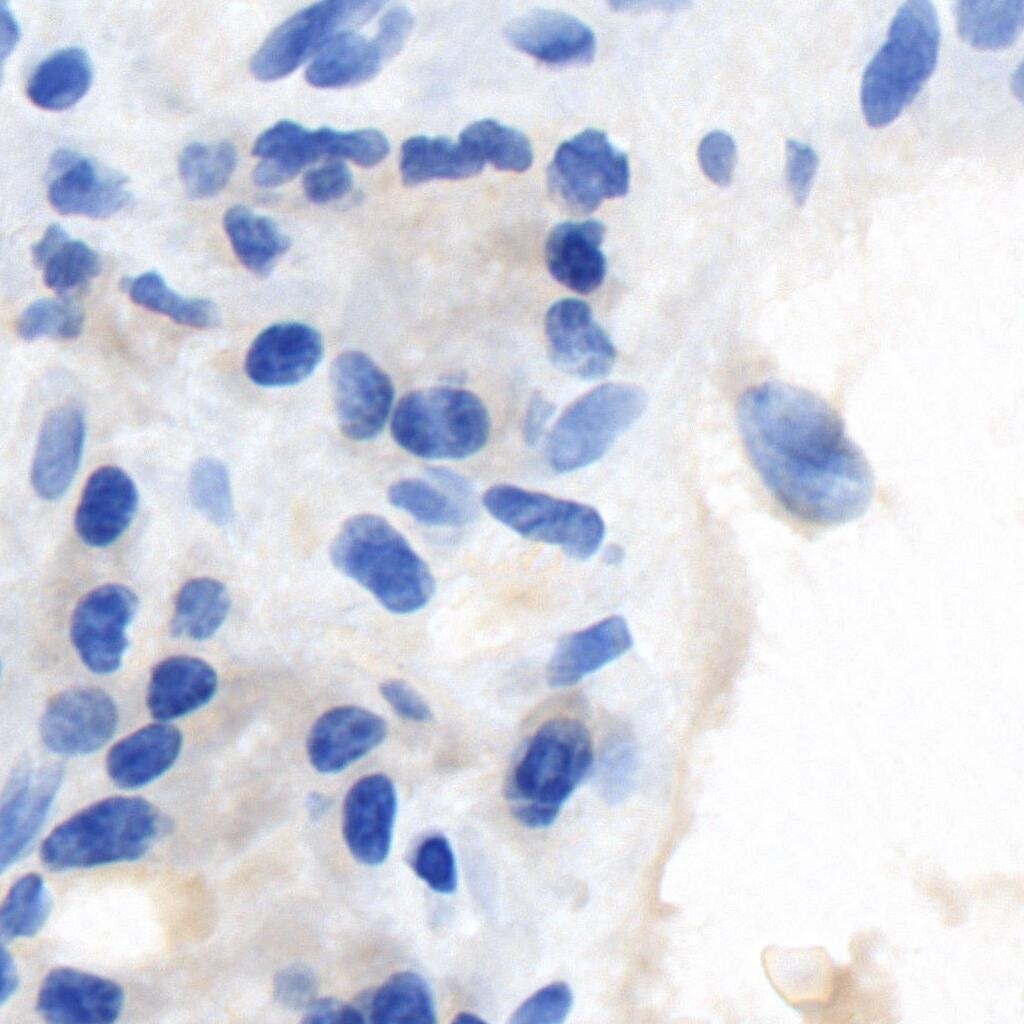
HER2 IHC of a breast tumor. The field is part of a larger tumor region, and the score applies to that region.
Region's HER2 IHC score: 0
Interpretation: negative